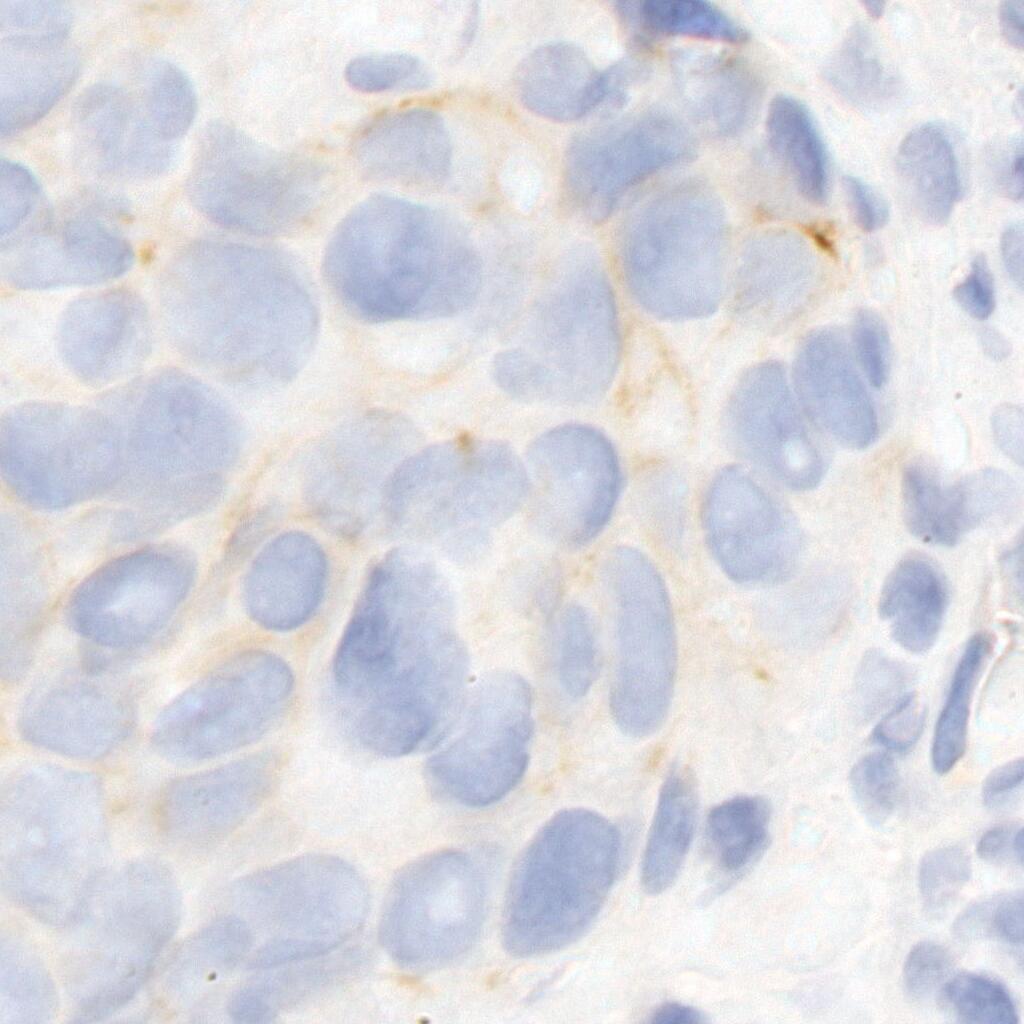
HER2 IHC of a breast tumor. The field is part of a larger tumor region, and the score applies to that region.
IHC score of the tumor region: 0
Interpretation: negative